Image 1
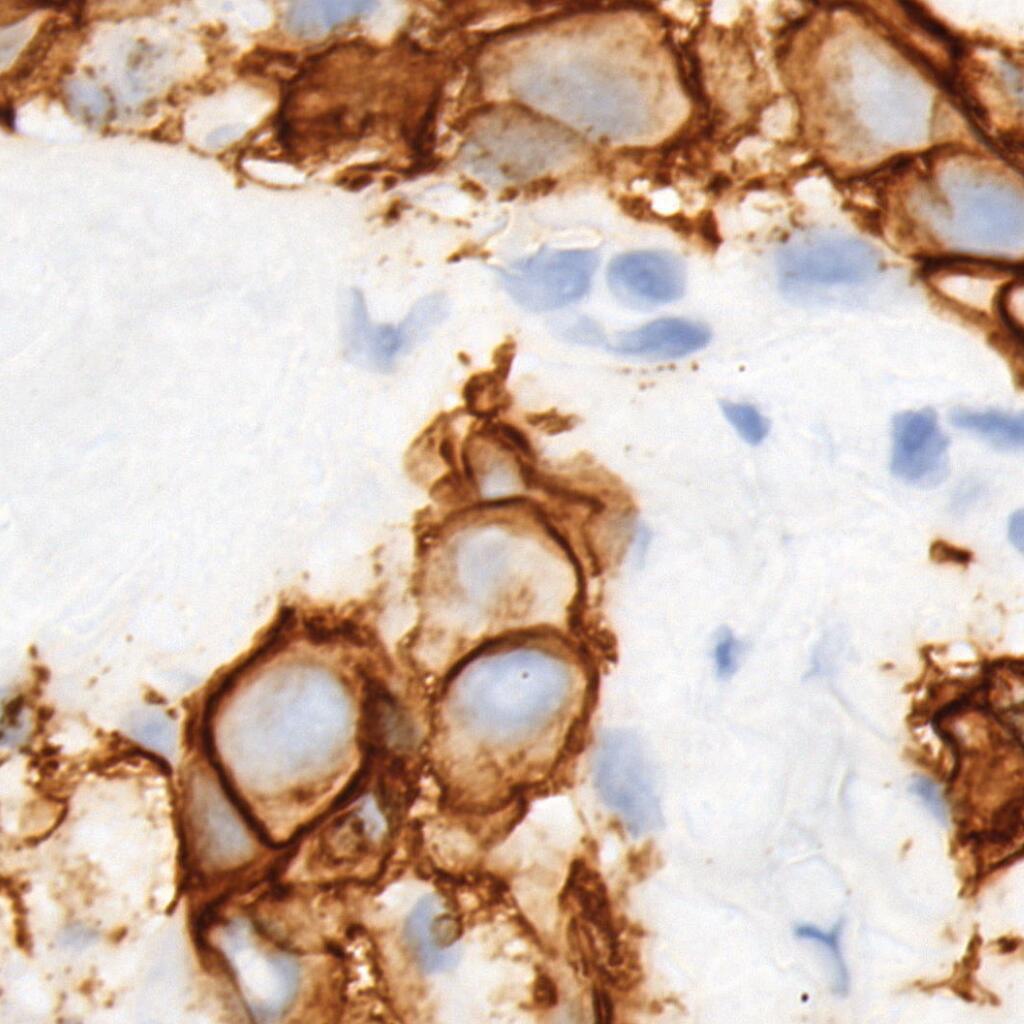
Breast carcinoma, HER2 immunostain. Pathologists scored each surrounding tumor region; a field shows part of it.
The region is positive for HER2 by immunohistochemistry (score 3+).
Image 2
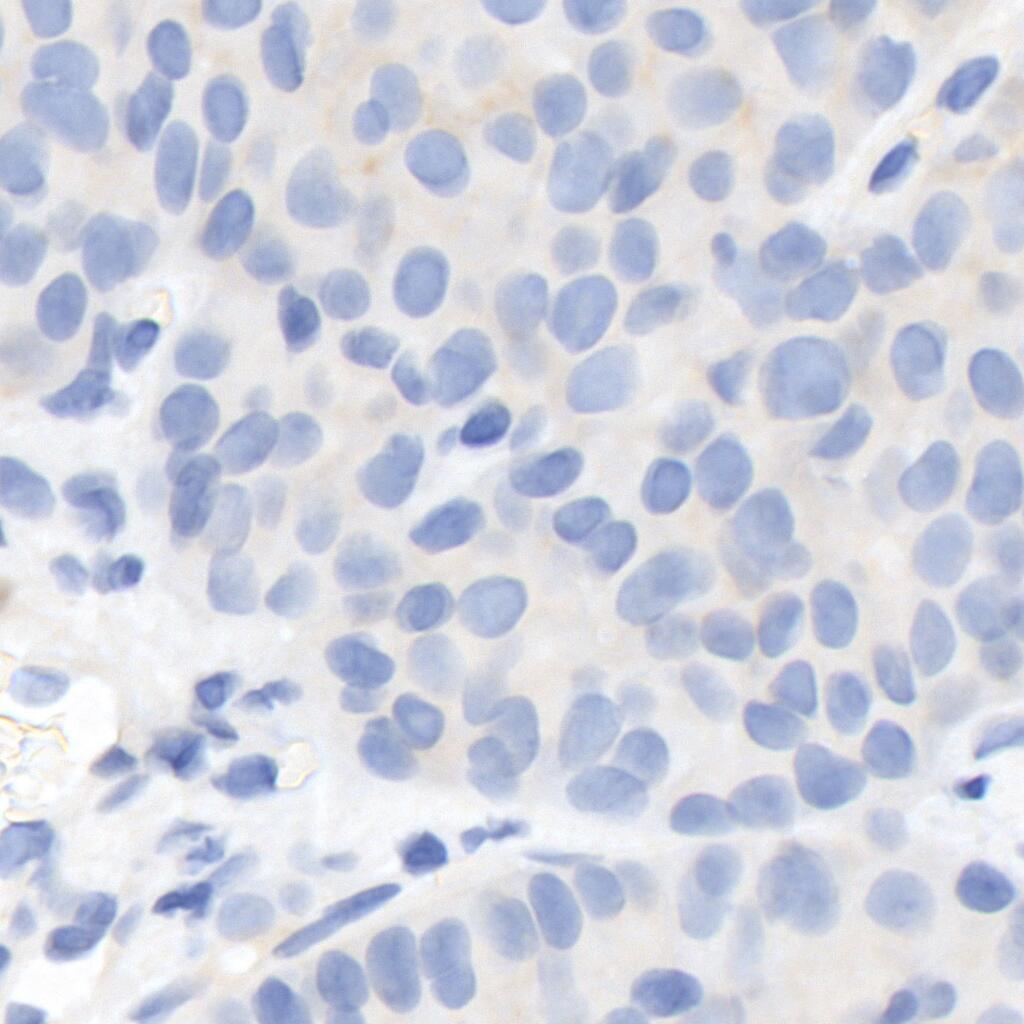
The region is negative for HER2 by immunohistochemistry (score 0).
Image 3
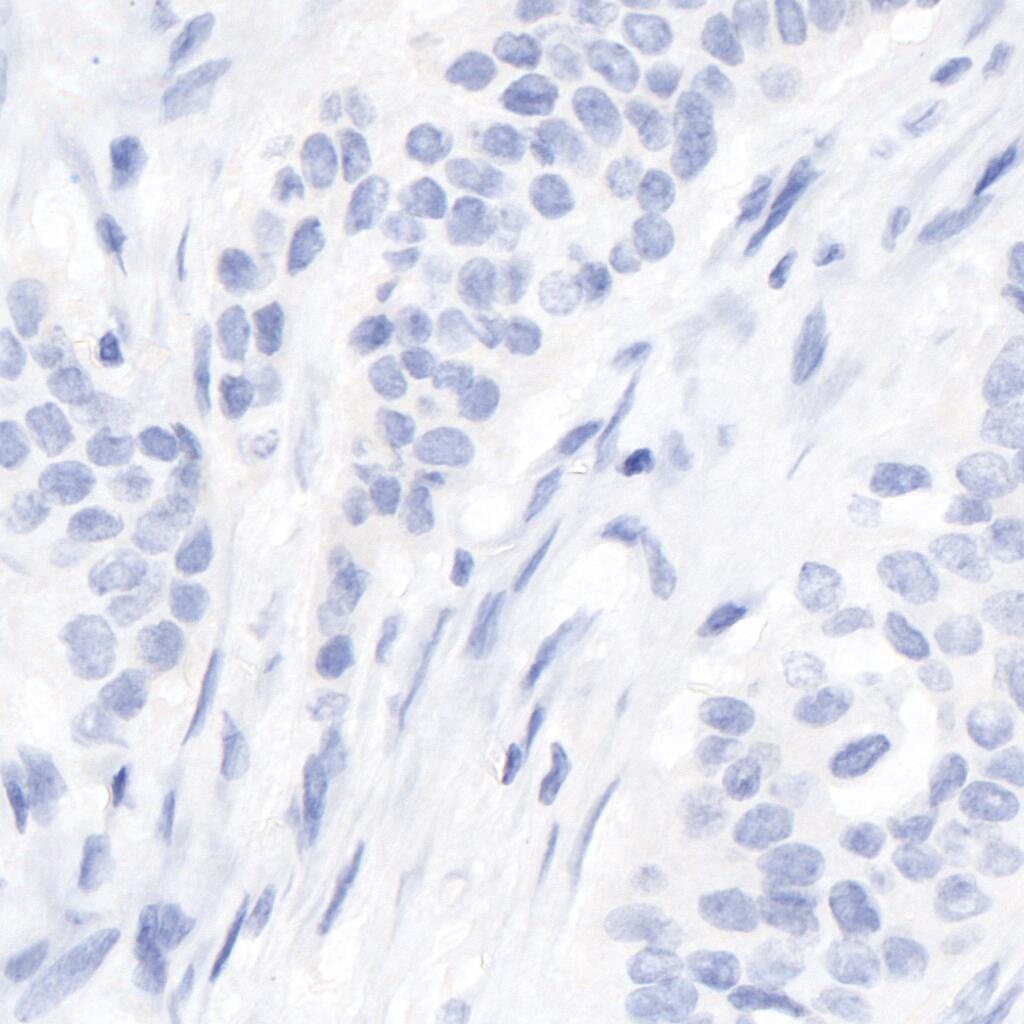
The region scores 0, which is negative.
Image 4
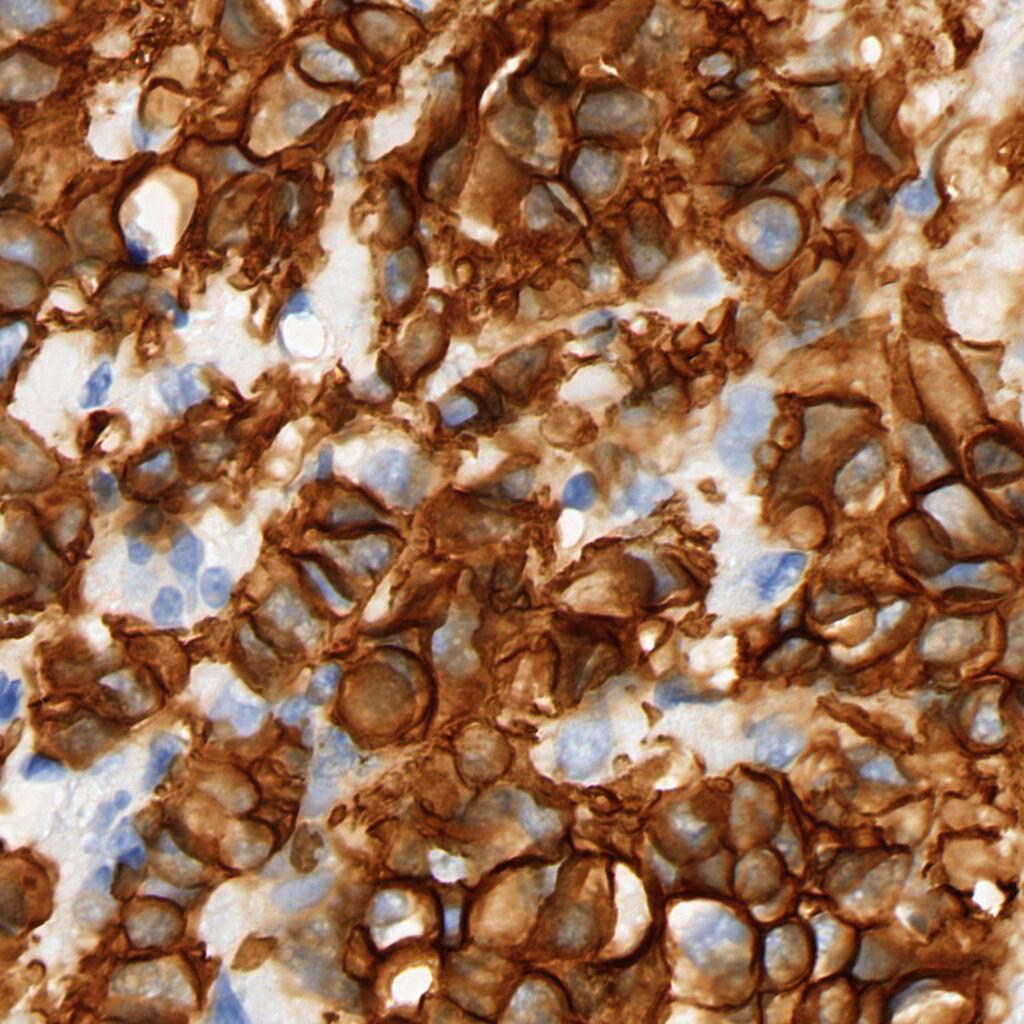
HER2 score of the region: 3+, positive.